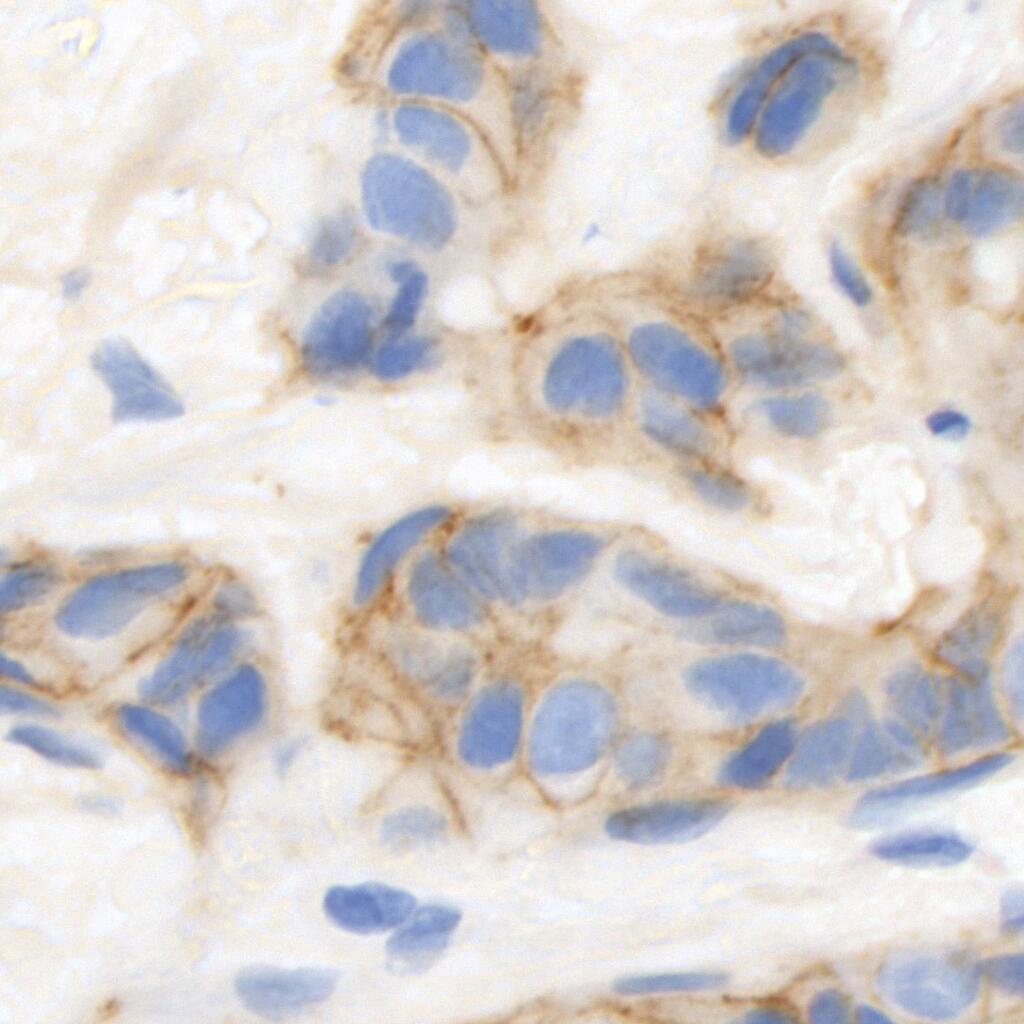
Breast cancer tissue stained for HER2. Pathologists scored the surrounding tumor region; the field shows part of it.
{"region_her2_ihc_score": "1+", "interpretation": "negative"}